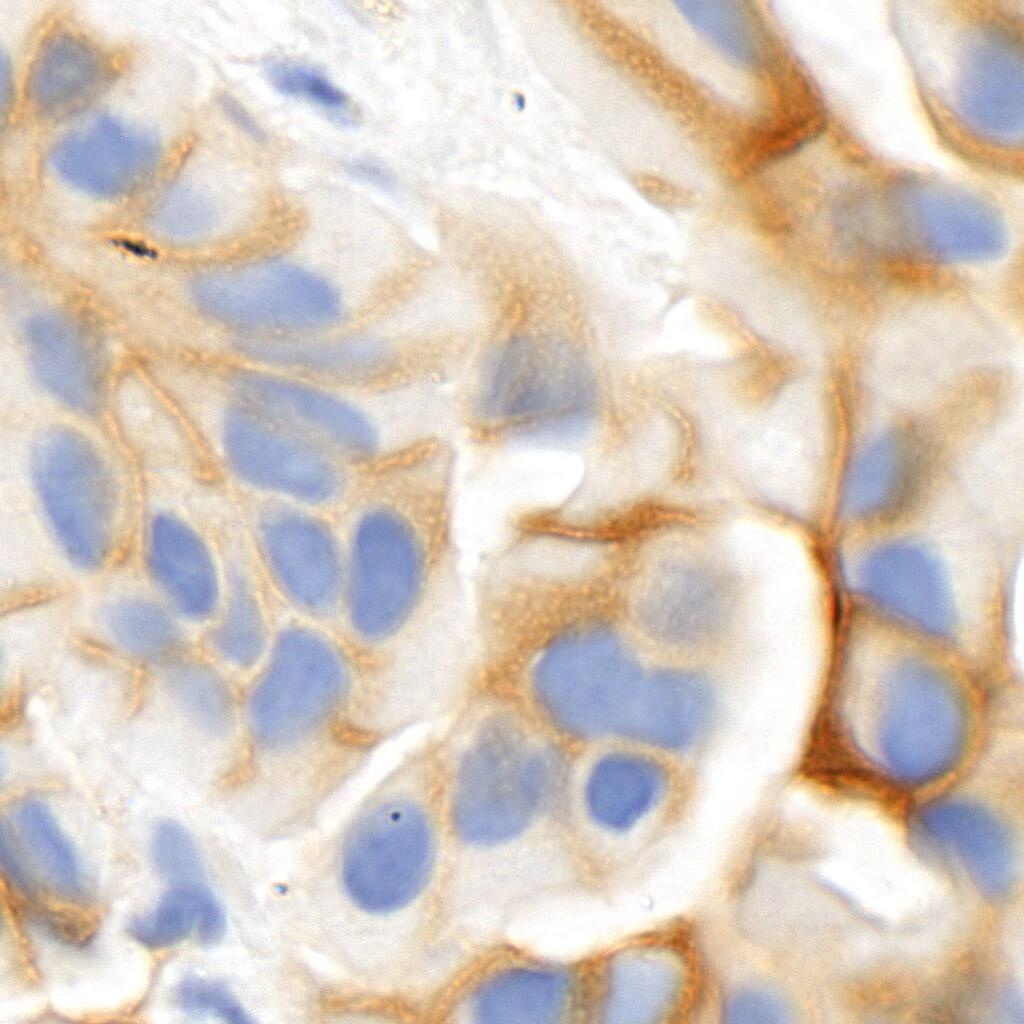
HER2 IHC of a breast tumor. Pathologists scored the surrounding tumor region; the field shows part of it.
The region scores 2+, a score defined as weak to moderate circumferential membrane staining in over 10% of tumor cells. The result is equivocal.